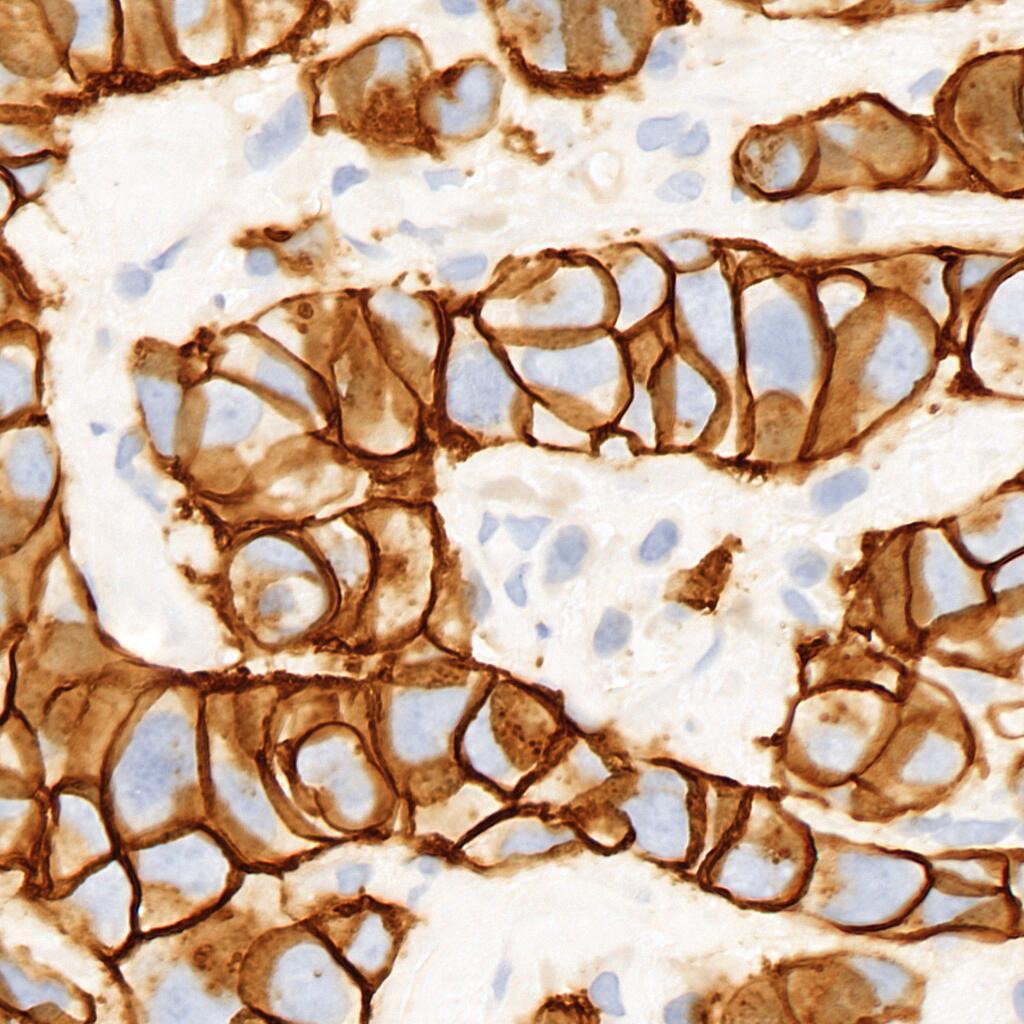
Breast carcinoma, HER2 immunostain.
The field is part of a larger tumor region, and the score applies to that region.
IHC score of the tumor region: 3+
Interpretation: positive